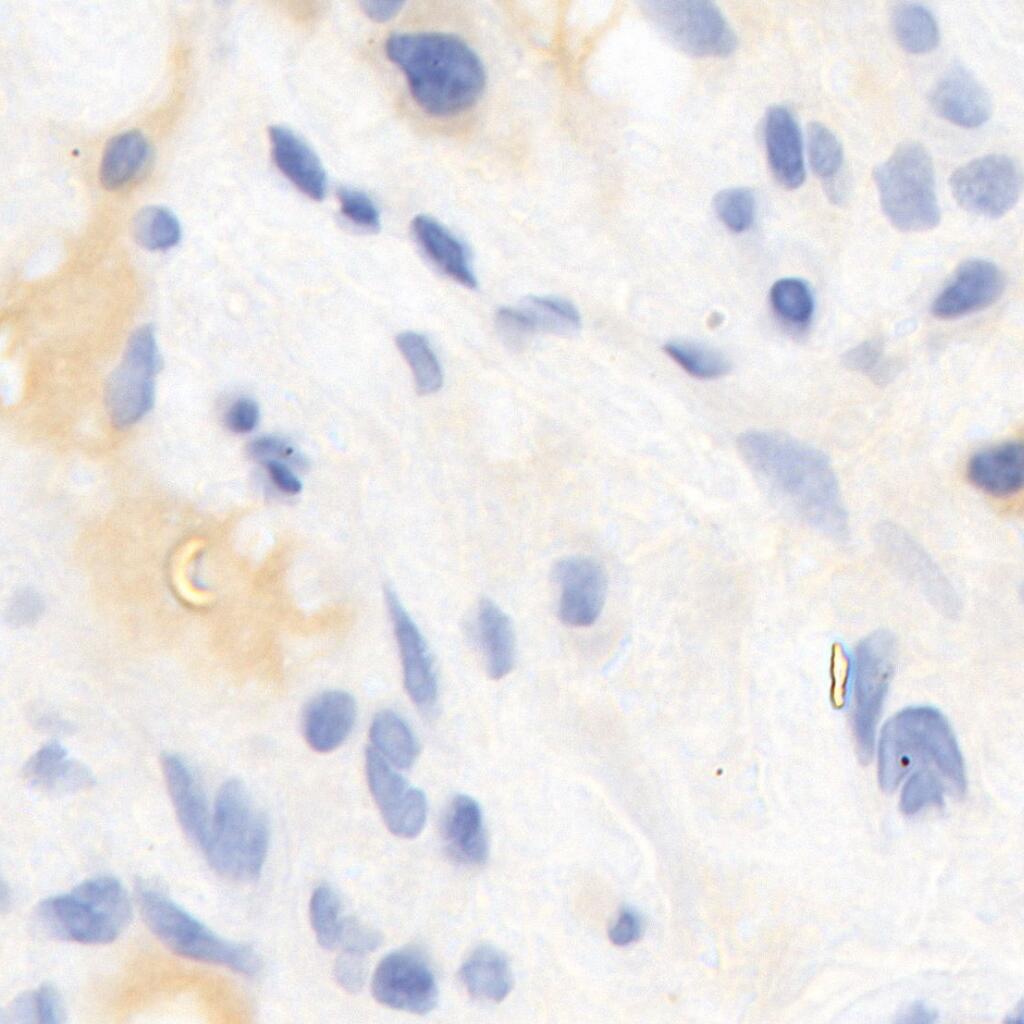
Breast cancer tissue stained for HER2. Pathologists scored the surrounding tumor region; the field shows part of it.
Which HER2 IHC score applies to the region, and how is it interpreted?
The region scores 0, which is negative. One field does not decide a patient's score, which is read over all tumor cells in the specimen.